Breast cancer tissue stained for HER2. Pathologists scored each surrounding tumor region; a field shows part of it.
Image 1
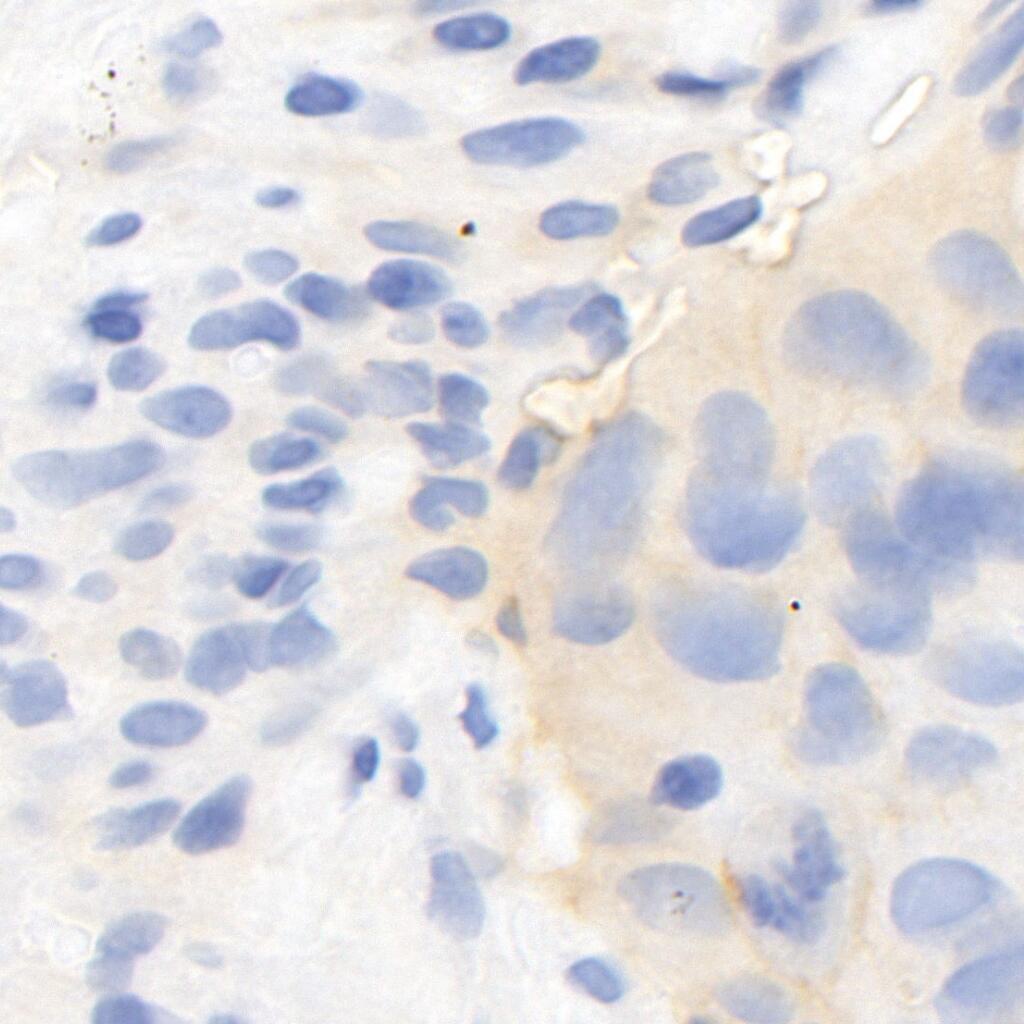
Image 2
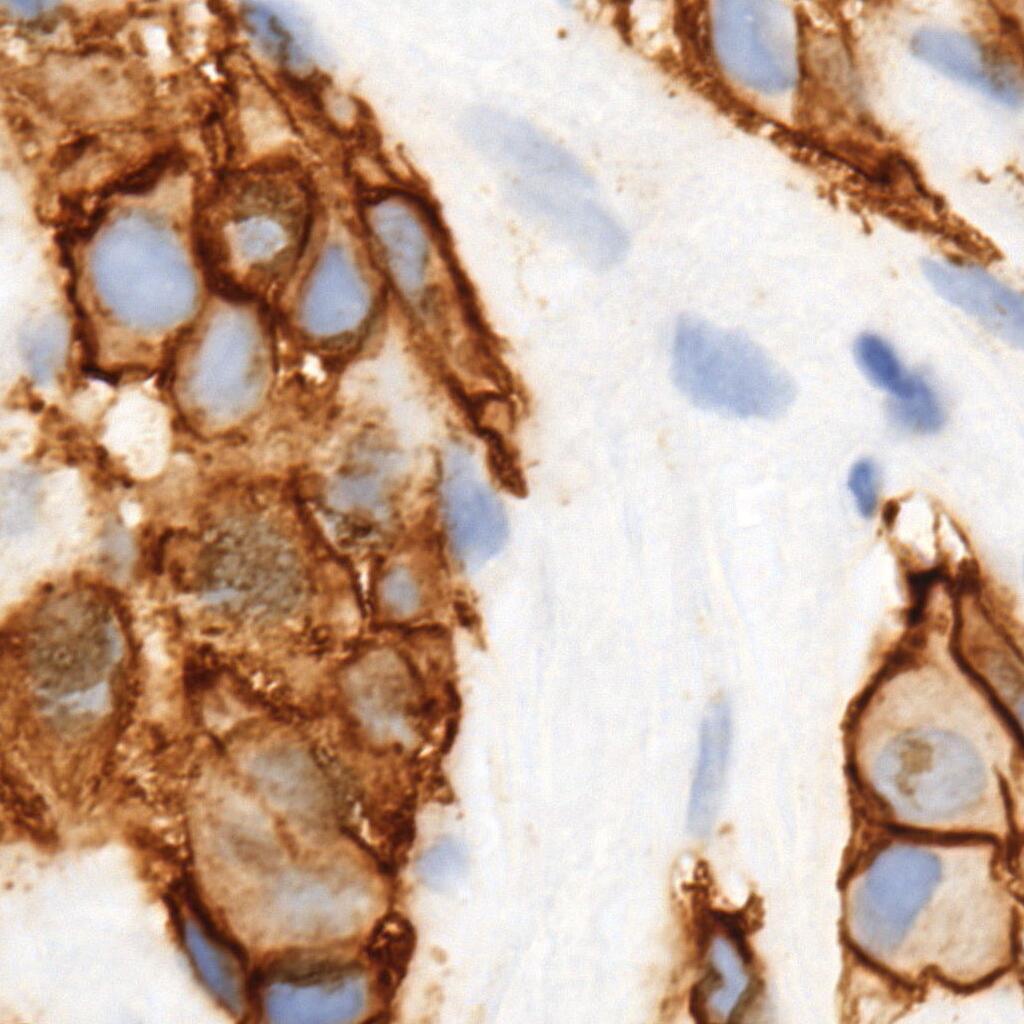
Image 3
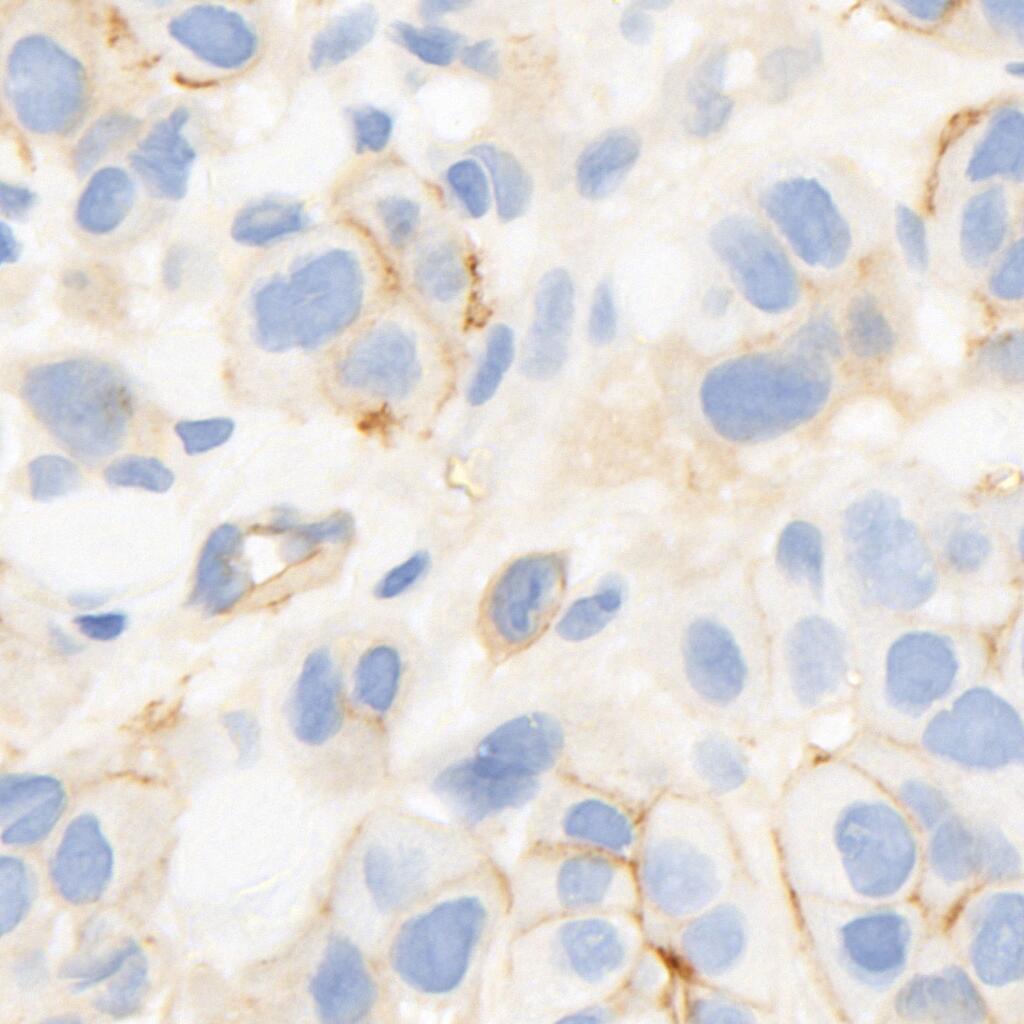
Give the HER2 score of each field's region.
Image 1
The region is negative for HER2 by immunohistochemistry (score 0).
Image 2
HER2 score of the region: 3+, positive. This score means strong, complete circumferential membrane staining in more than 10% of tumor cells.
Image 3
The region scores 1+, a score defined as faint or weak, incomplete membrane staining. The result is negative.